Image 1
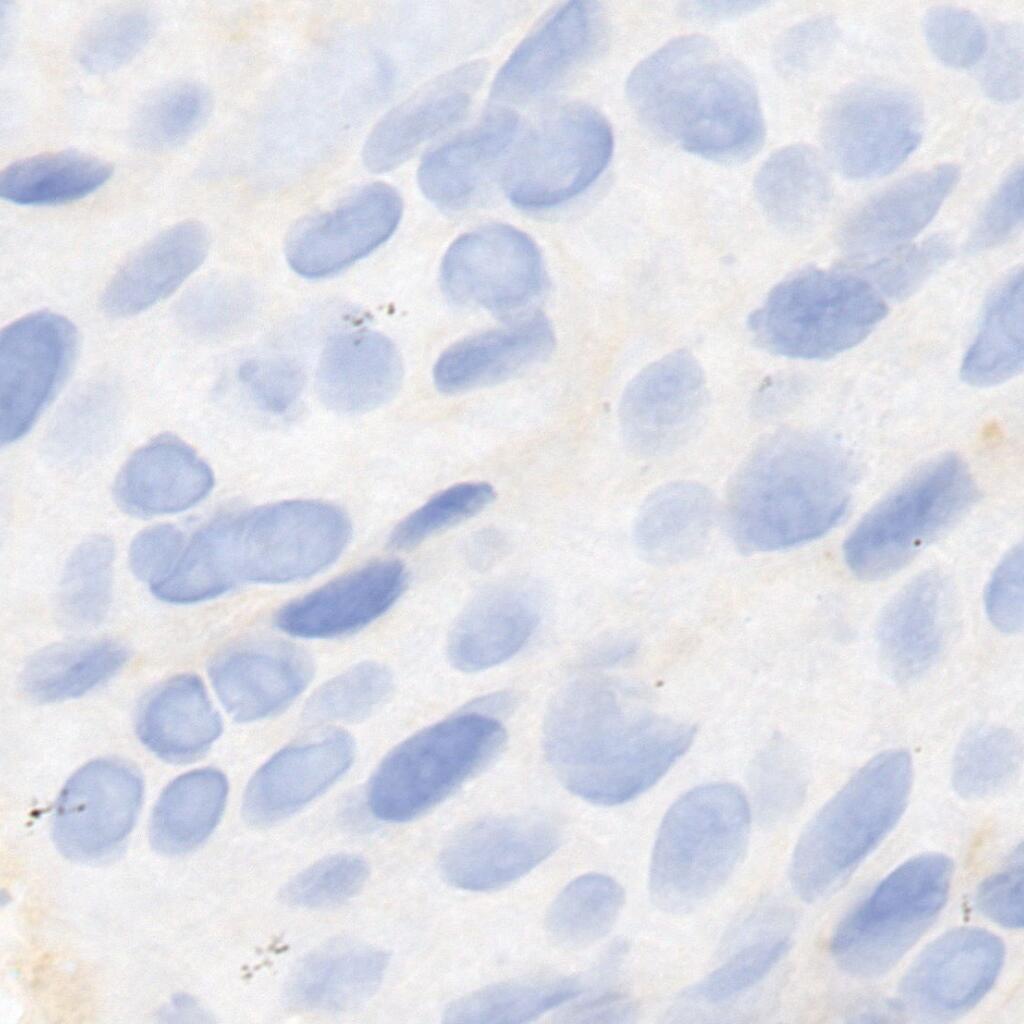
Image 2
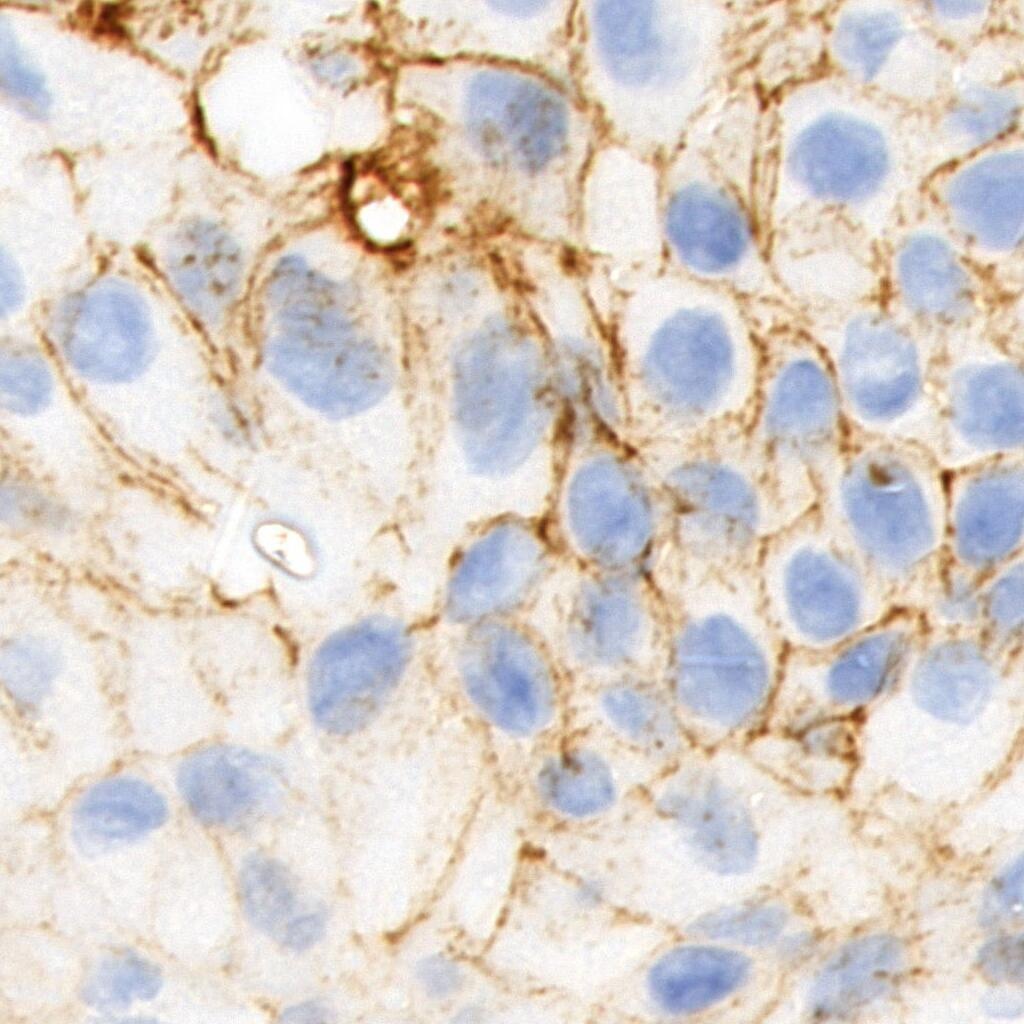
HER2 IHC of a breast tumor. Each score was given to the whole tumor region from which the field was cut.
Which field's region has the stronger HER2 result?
The region of Image 2 (2+) scores higher than the region of Image 1 (0).
Image 1: negative.
Image 2: equivocal.